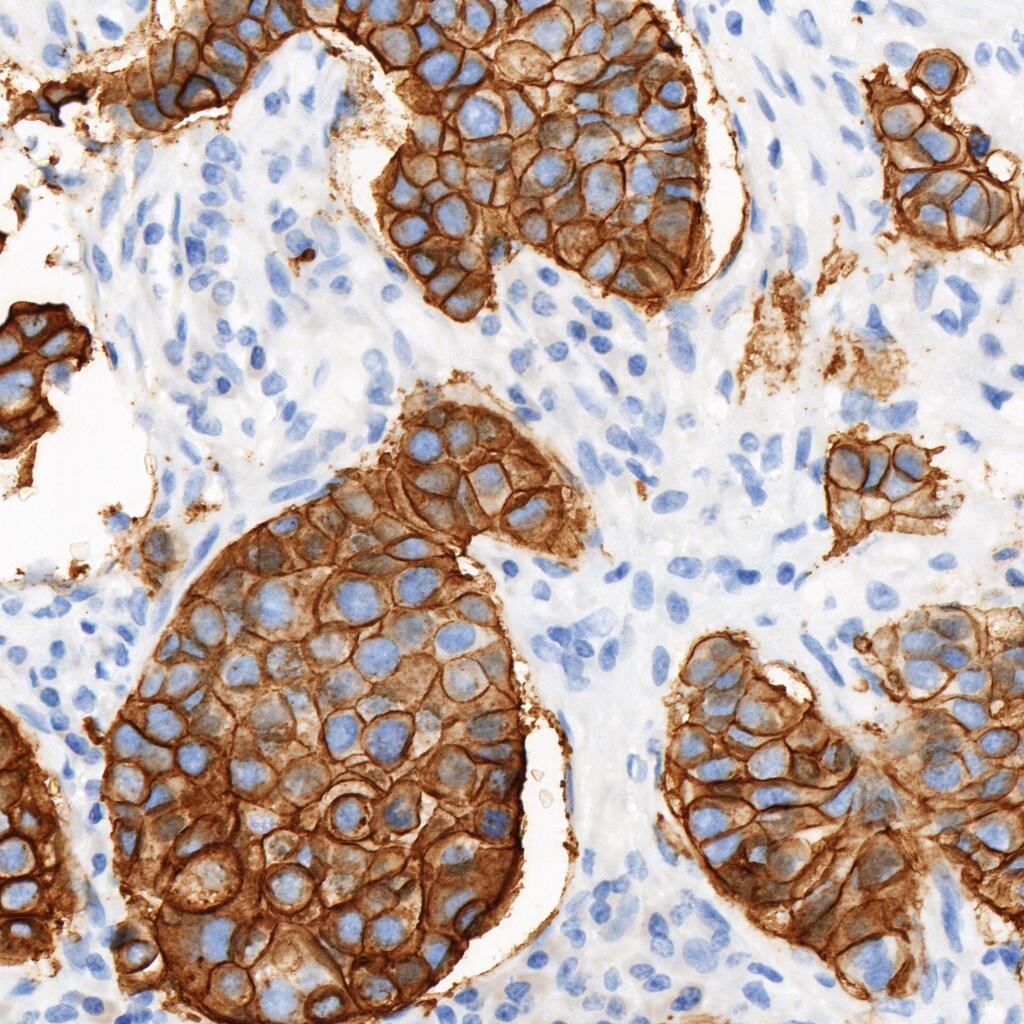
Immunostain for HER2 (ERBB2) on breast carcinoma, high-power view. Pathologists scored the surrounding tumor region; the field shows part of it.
{"region_her2_score": "3+", "interpretation": "positive"}